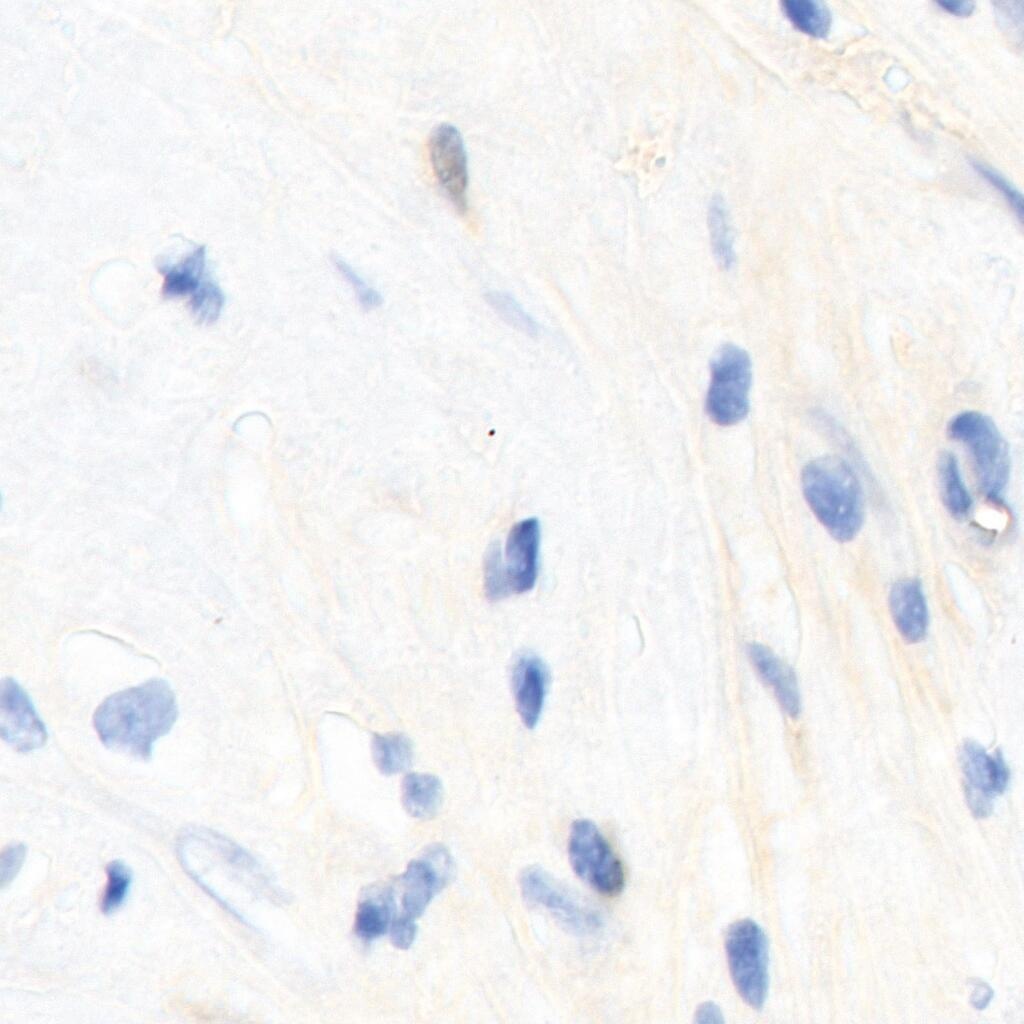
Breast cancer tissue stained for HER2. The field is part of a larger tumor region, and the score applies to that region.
IHC score of the tumor region: 0, negative.